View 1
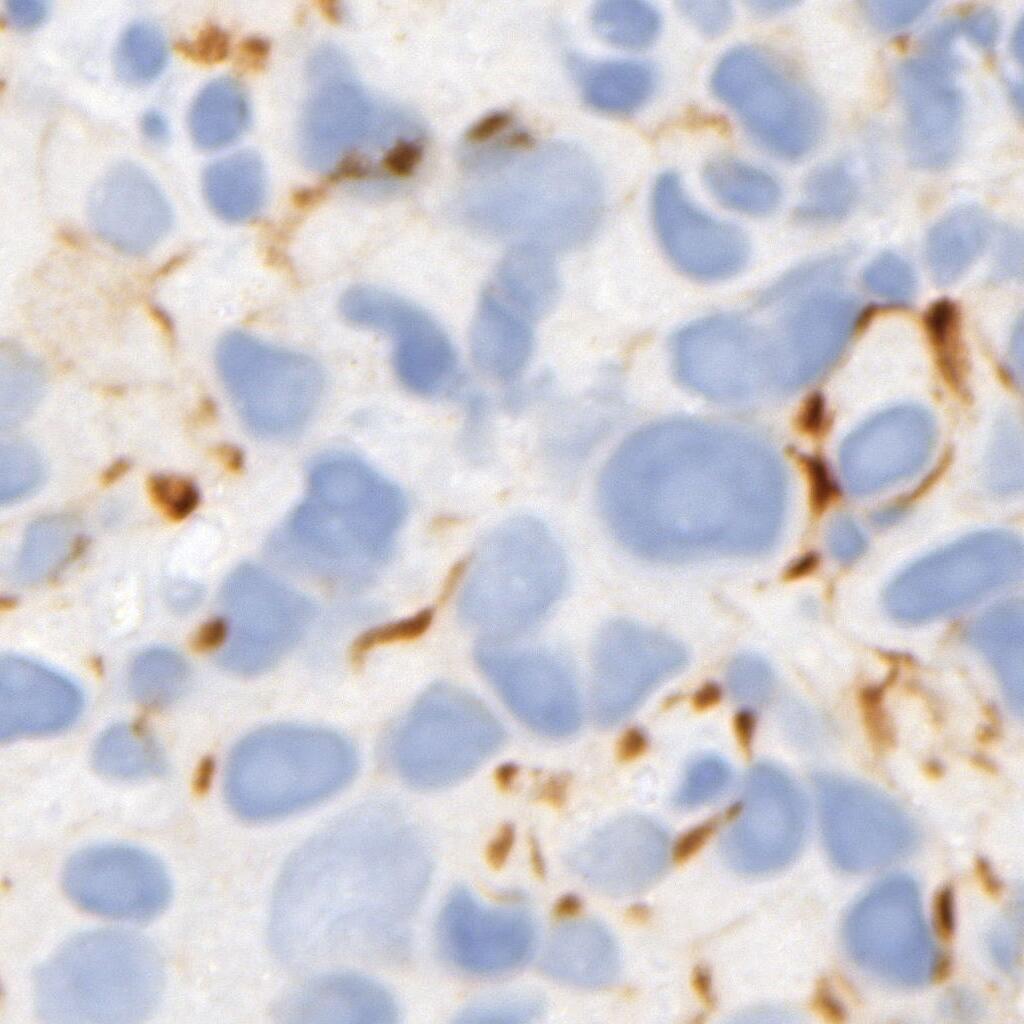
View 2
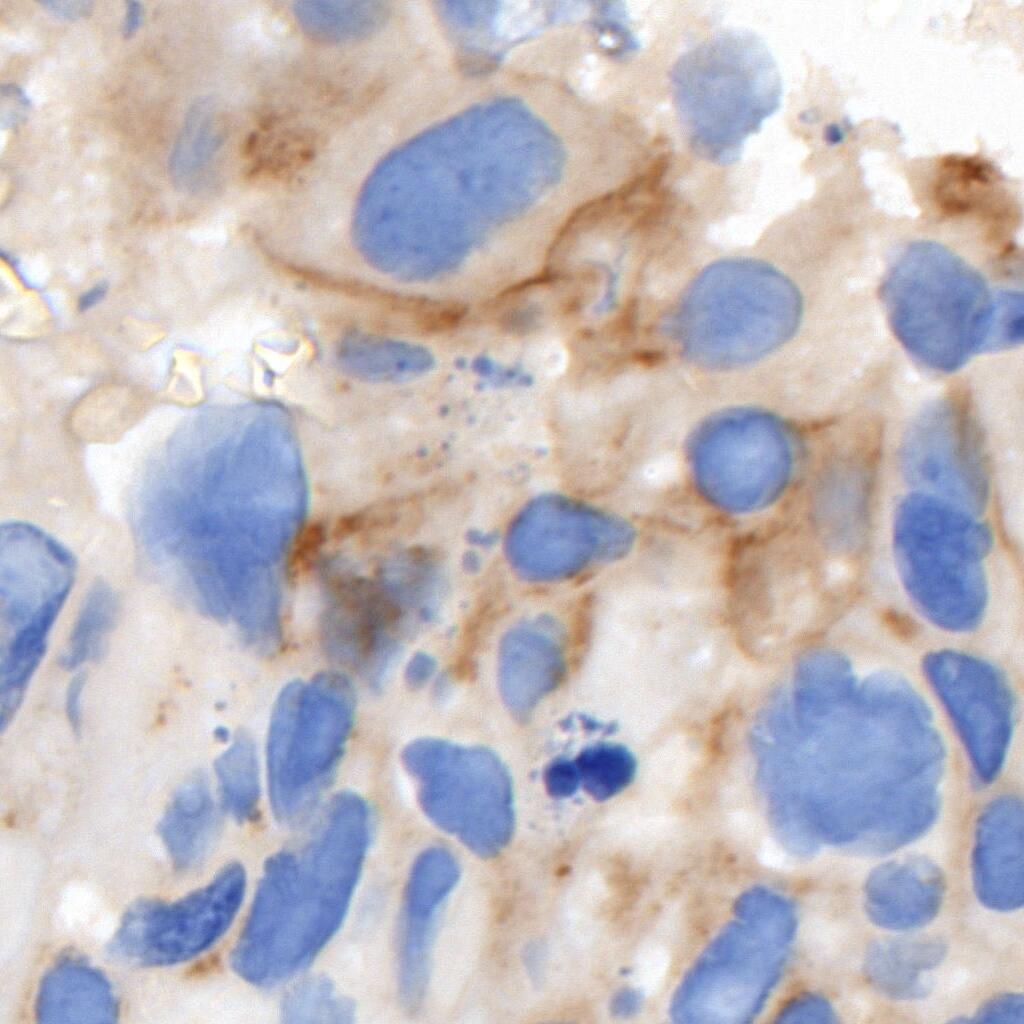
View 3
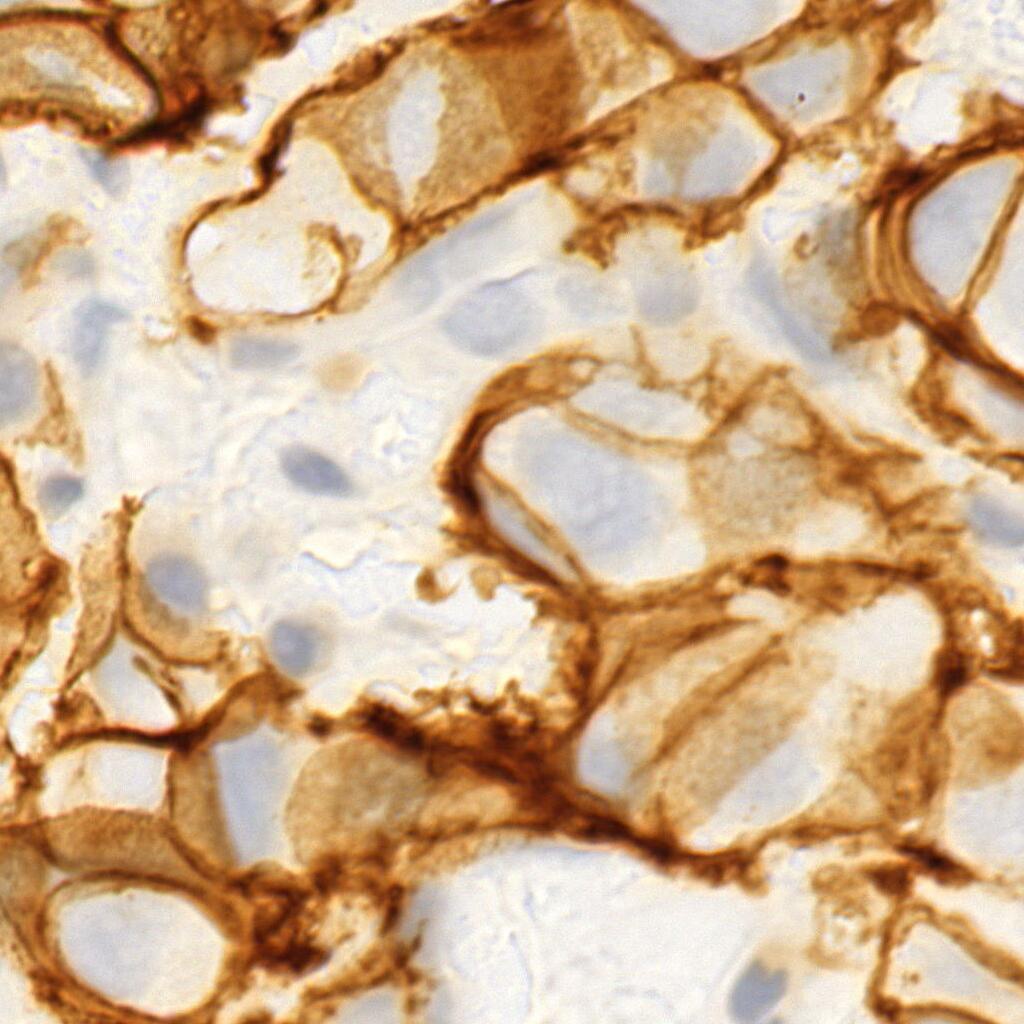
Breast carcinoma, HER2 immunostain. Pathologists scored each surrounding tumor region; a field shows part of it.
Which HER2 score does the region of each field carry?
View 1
HER2 score of the region: 1+, negative.
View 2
The region is equivocal for HER2 by immunohistochemistry (score 2+).
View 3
The region scores 3+, which is positive.